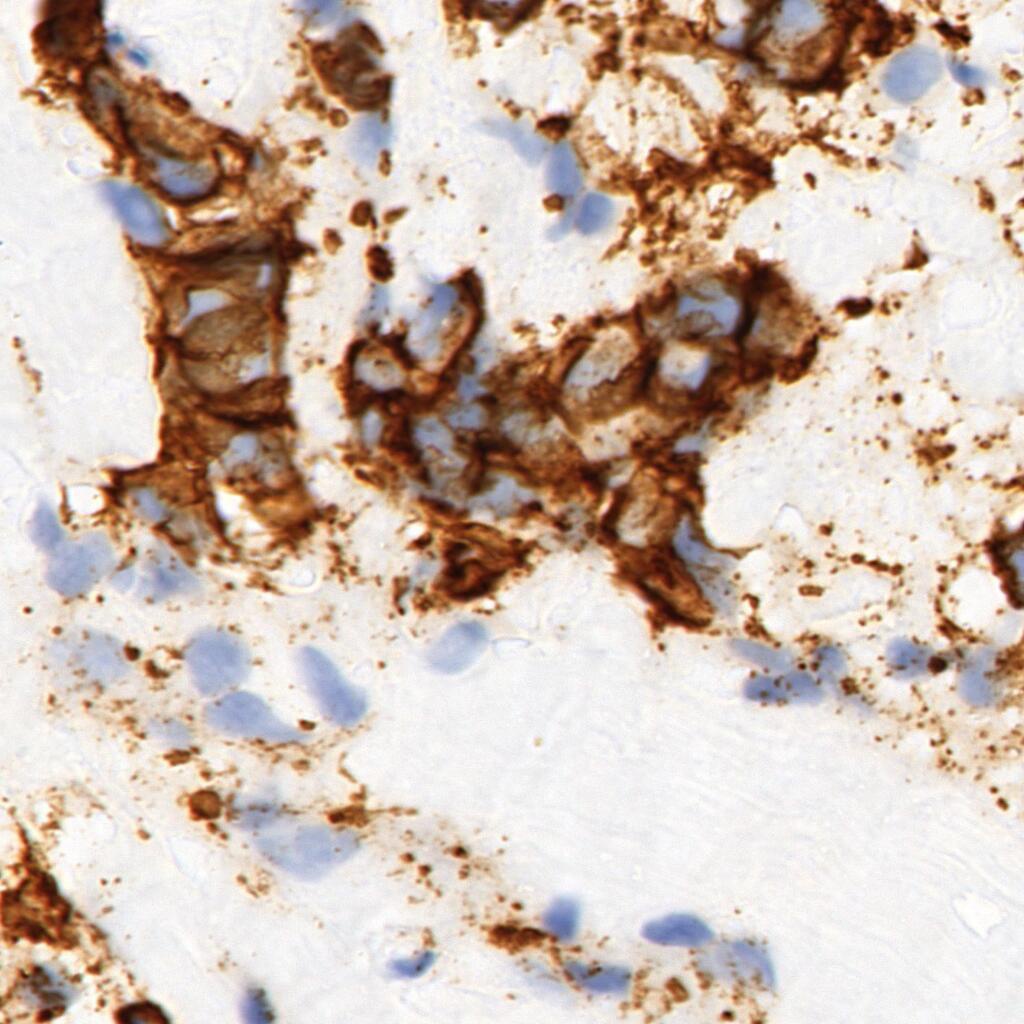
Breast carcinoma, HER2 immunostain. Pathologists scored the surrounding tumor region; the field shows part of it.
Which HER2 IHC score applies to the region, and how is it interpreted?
IHC score of the tumor region: 3+, positive. This score means intense, complete circumferential membrane staining in over 10% of tumor cells.